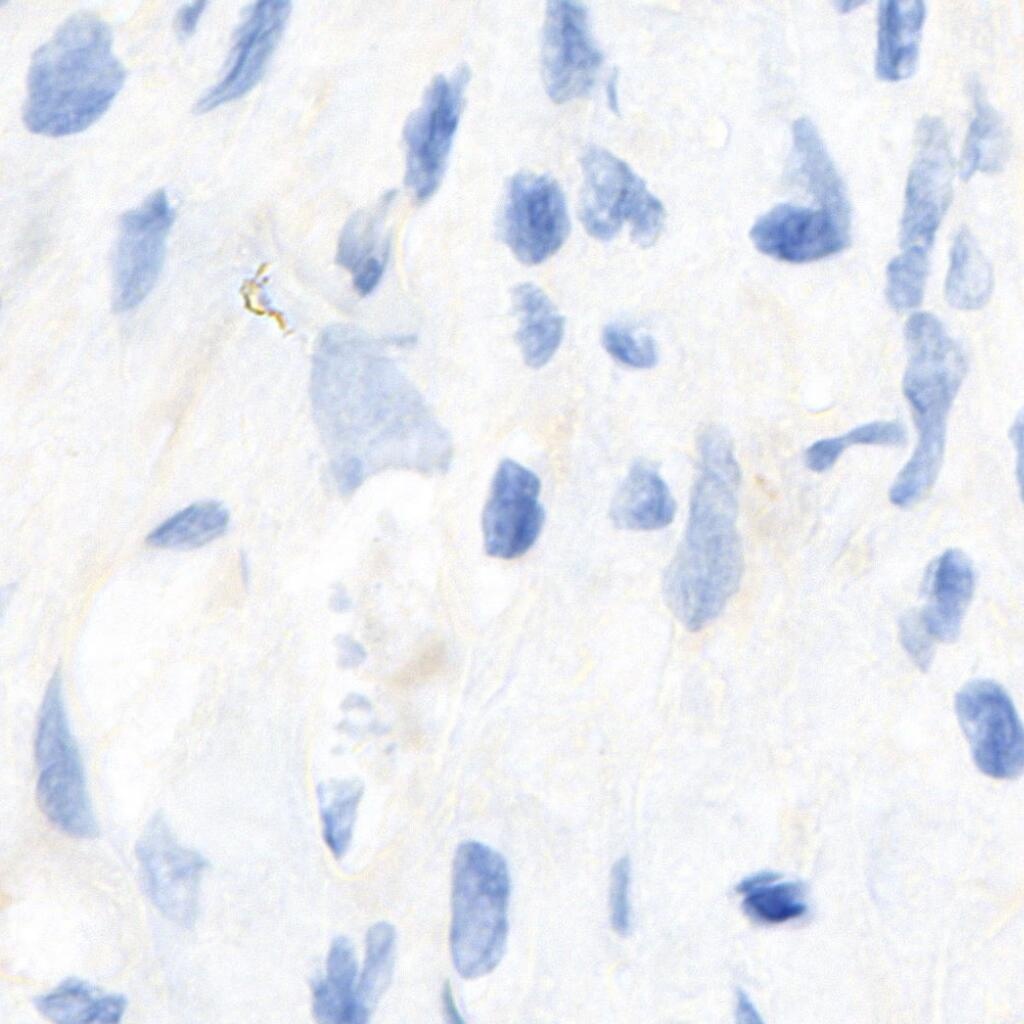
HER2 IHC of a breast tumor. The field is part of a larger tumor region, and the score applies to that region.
IHC score of the tumor region: 0, negative.